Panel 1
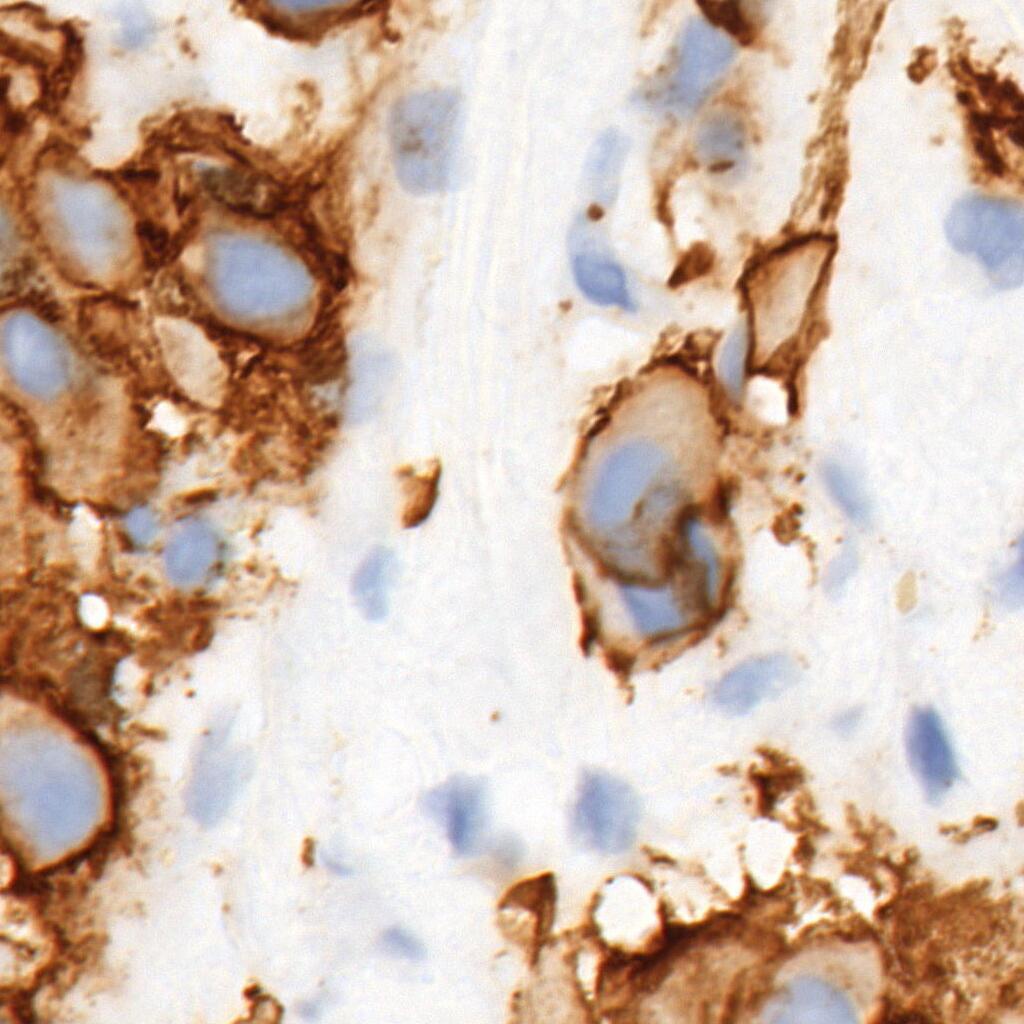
HER2 immunohistochemistry of breast cancer at high magnification.
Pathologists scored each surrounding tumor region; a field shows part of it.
HER2 score of the region: 3+, positive.
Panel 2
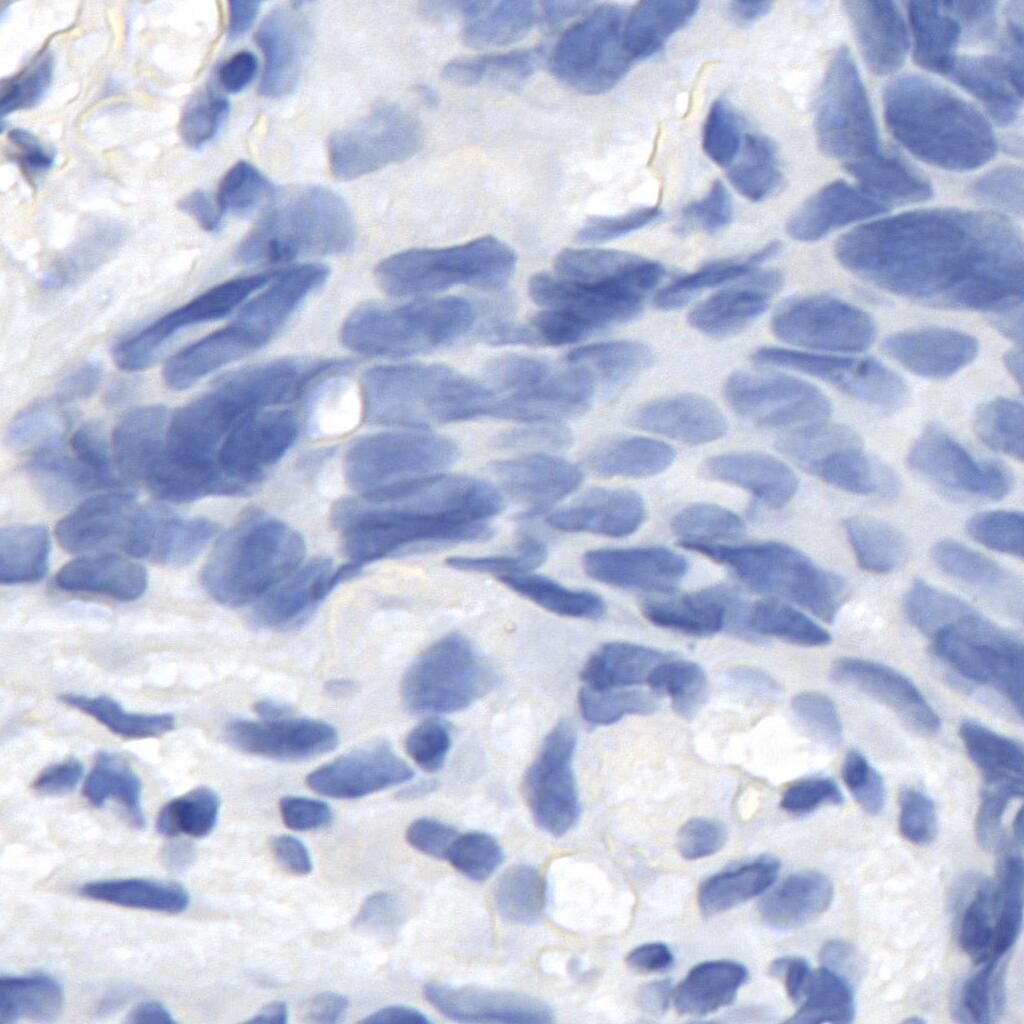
IHC score of the tumor region: 0 (negative).
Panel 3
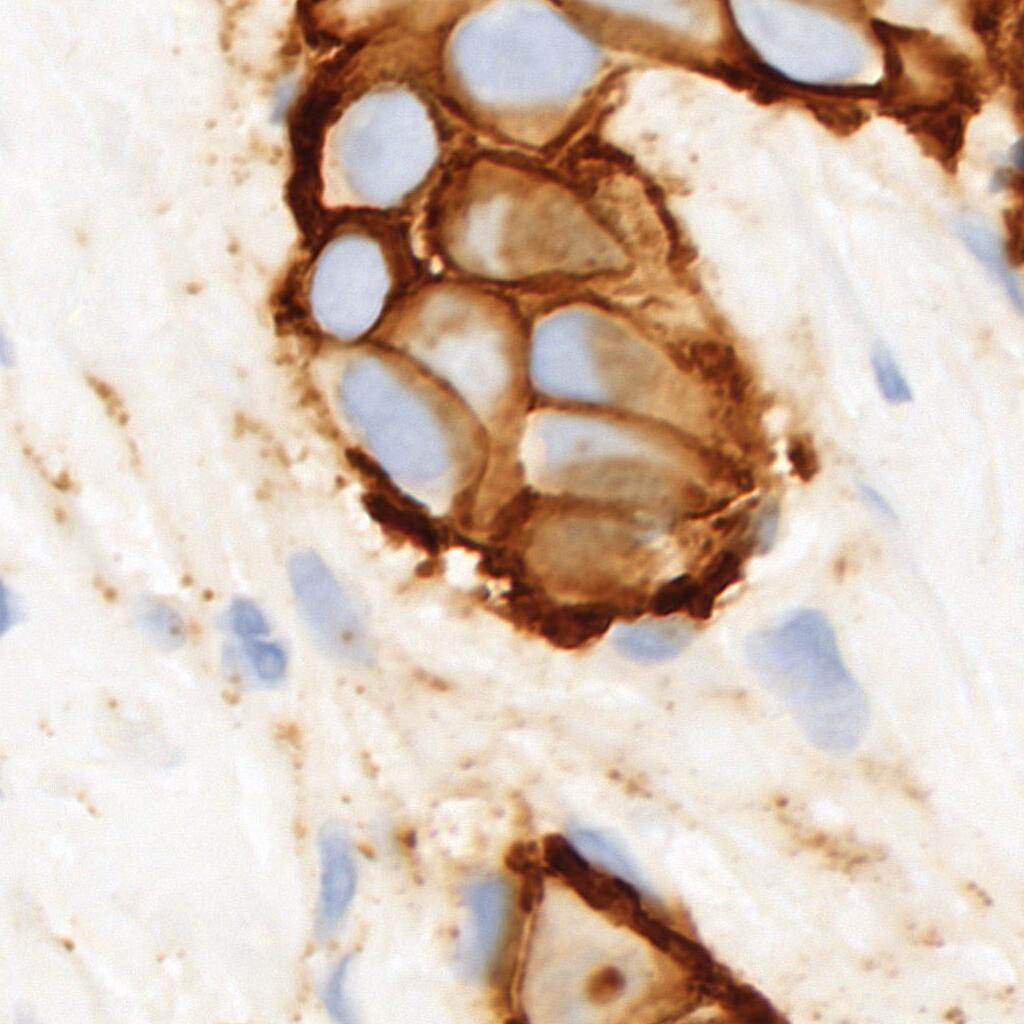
The region is positive for HER2 by immunohistochemistry (score 3+).